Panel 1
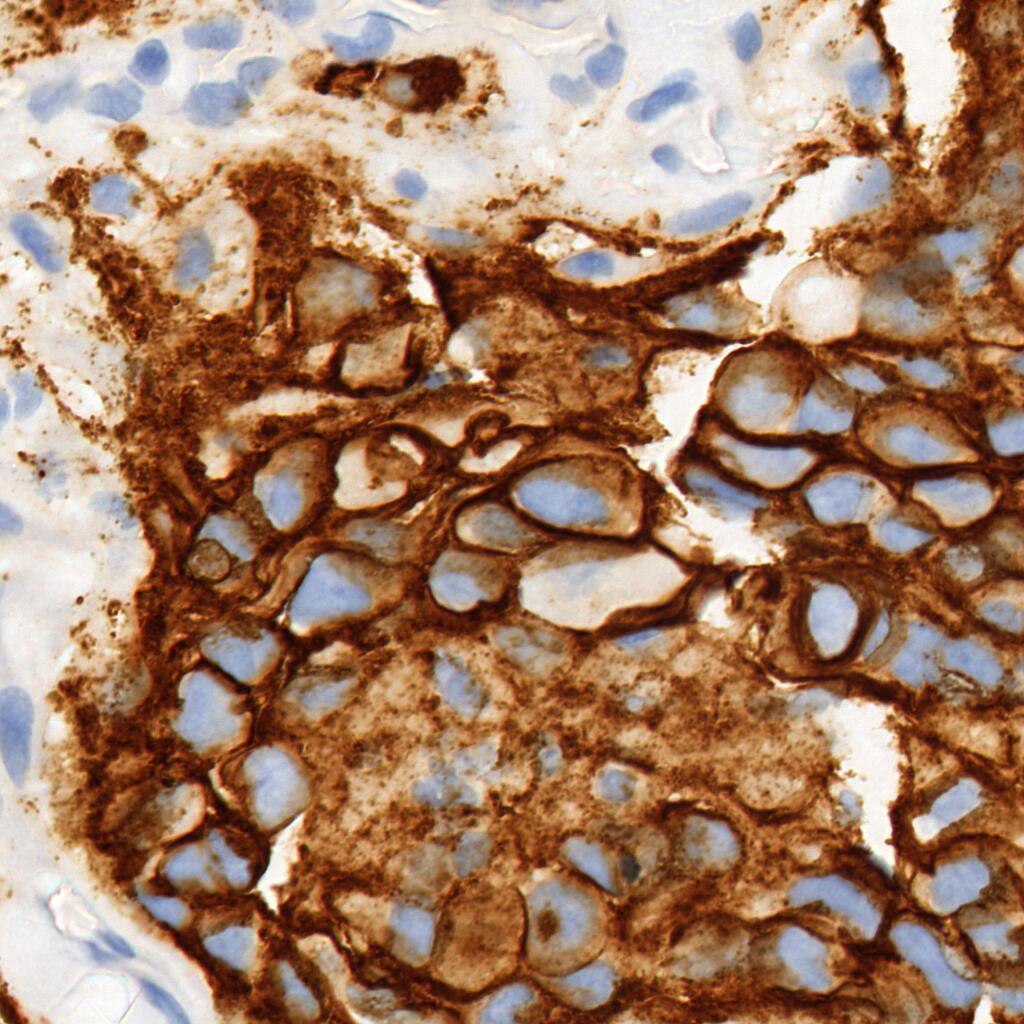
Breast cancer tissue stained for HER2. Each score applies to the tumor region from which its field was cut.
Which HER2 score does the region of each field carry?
The region is positive for HER2 by immunohistochemistry (score 3+).
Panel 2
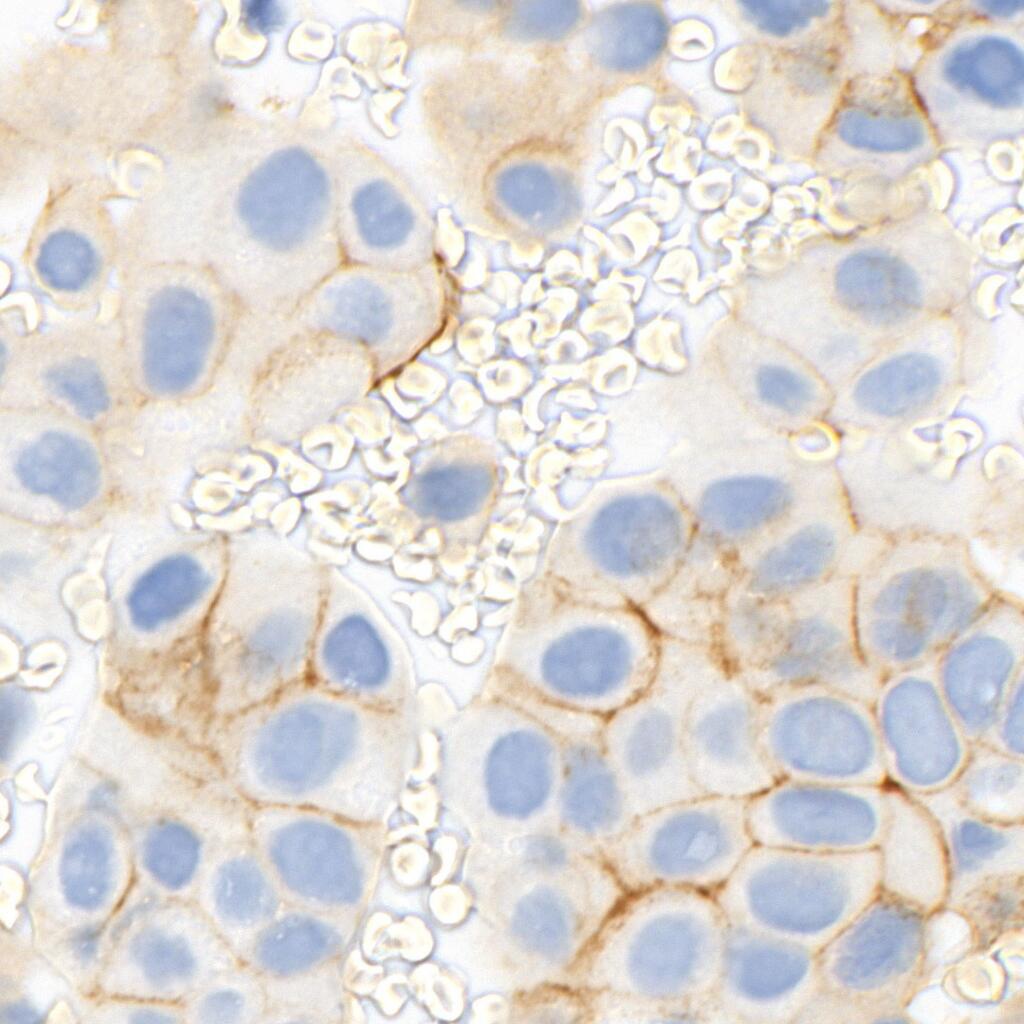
The region scores 1+, which is negative.